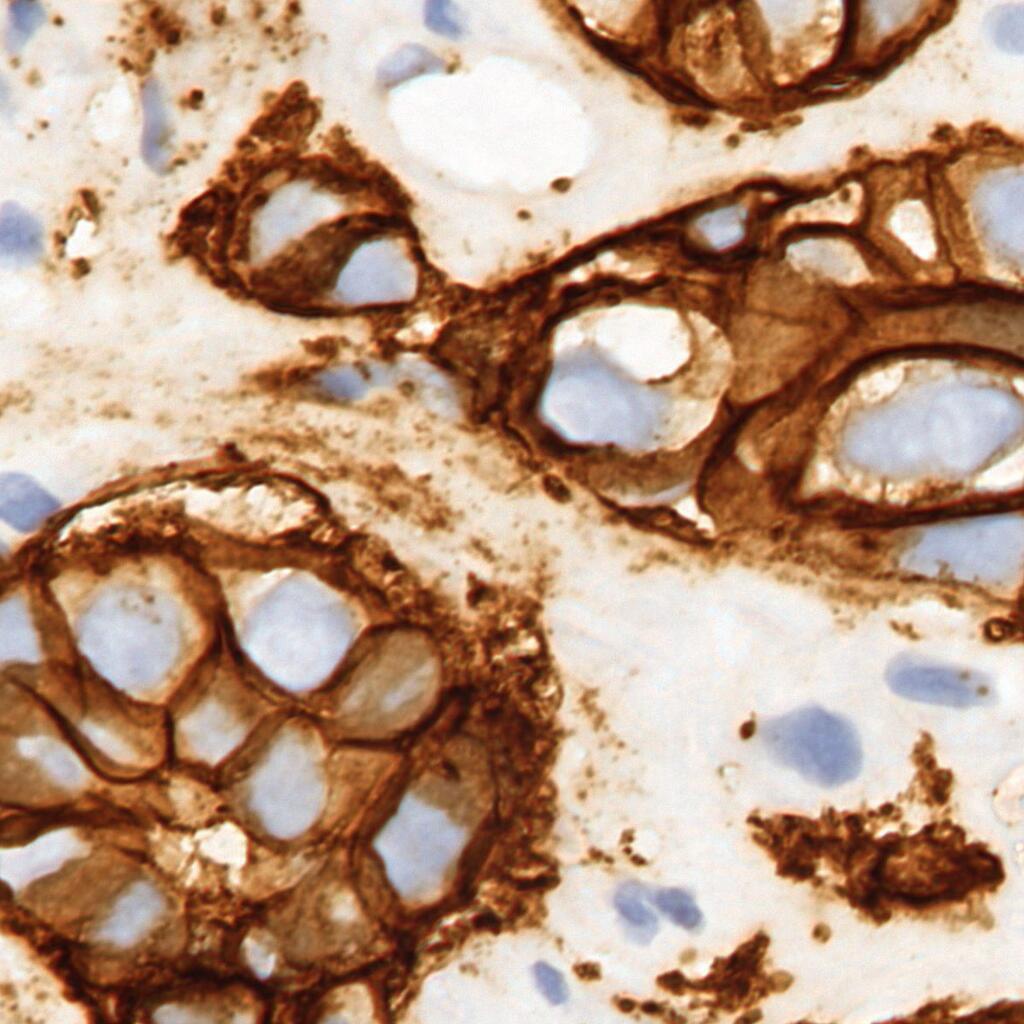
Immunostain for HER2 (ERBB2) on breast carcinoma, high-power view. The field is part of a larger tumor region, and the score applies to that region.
HER2 score of the region: 3+, positive. This score means strong, complete circumferential membrane staining in more than 10% of tumor cells. A patient's HER2 score is read over the whole tumor, not one field.